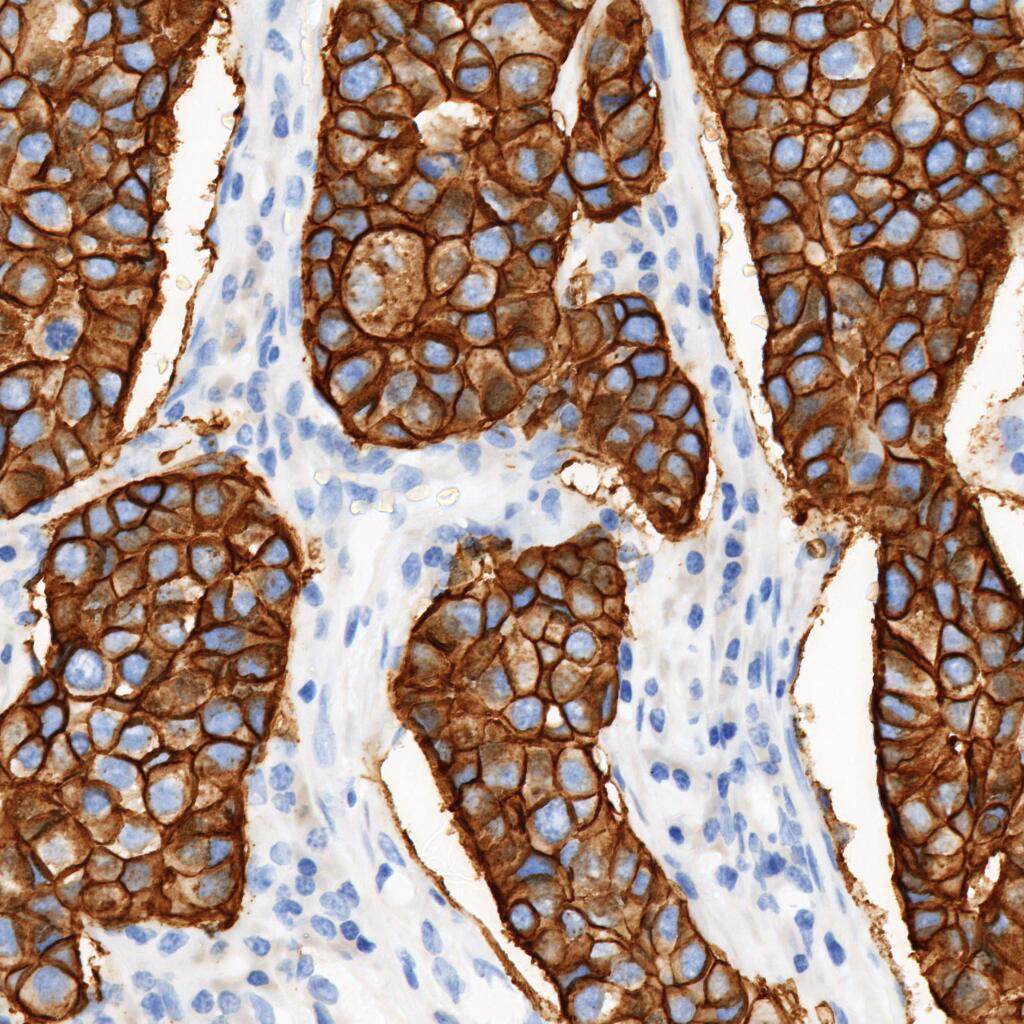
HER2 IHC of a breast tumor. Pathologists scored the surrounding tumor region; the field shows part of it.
The region is positive for HER2 by immunohistochemistry (score 3+).